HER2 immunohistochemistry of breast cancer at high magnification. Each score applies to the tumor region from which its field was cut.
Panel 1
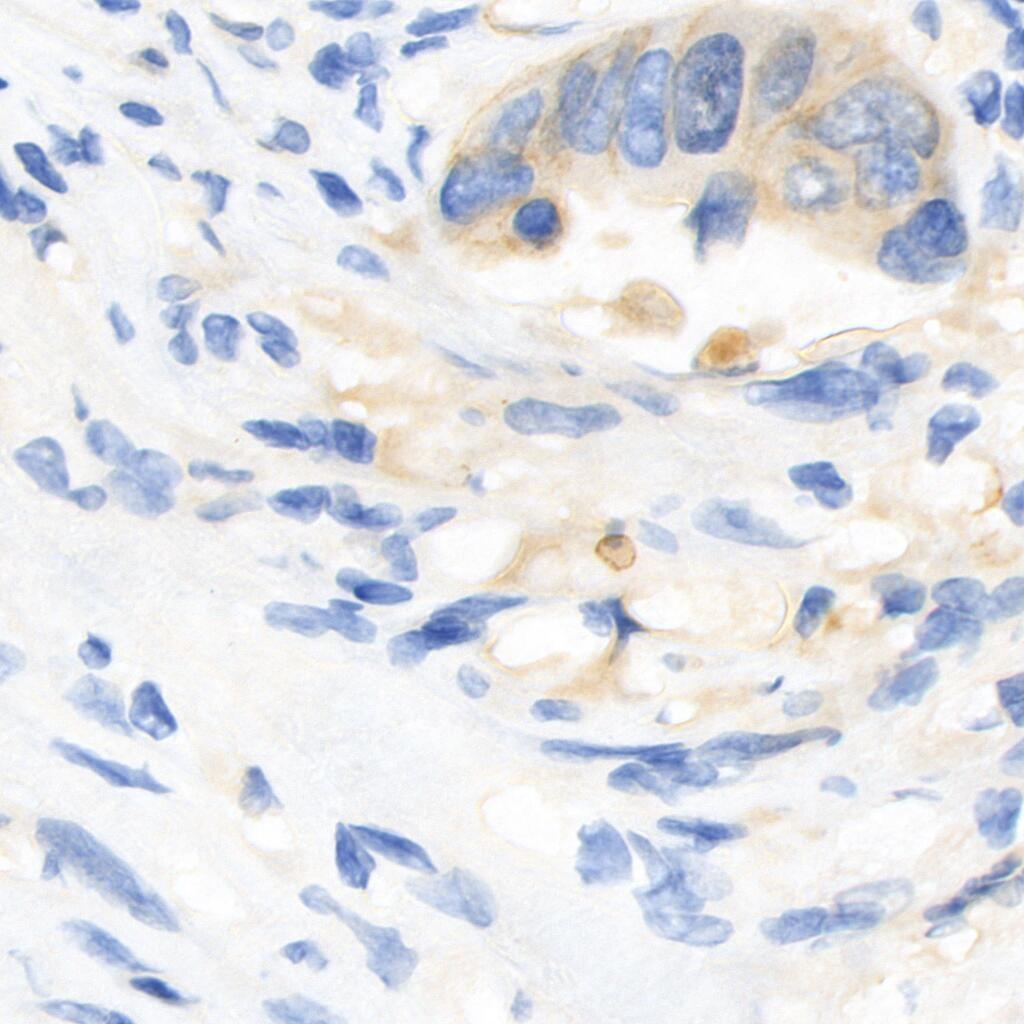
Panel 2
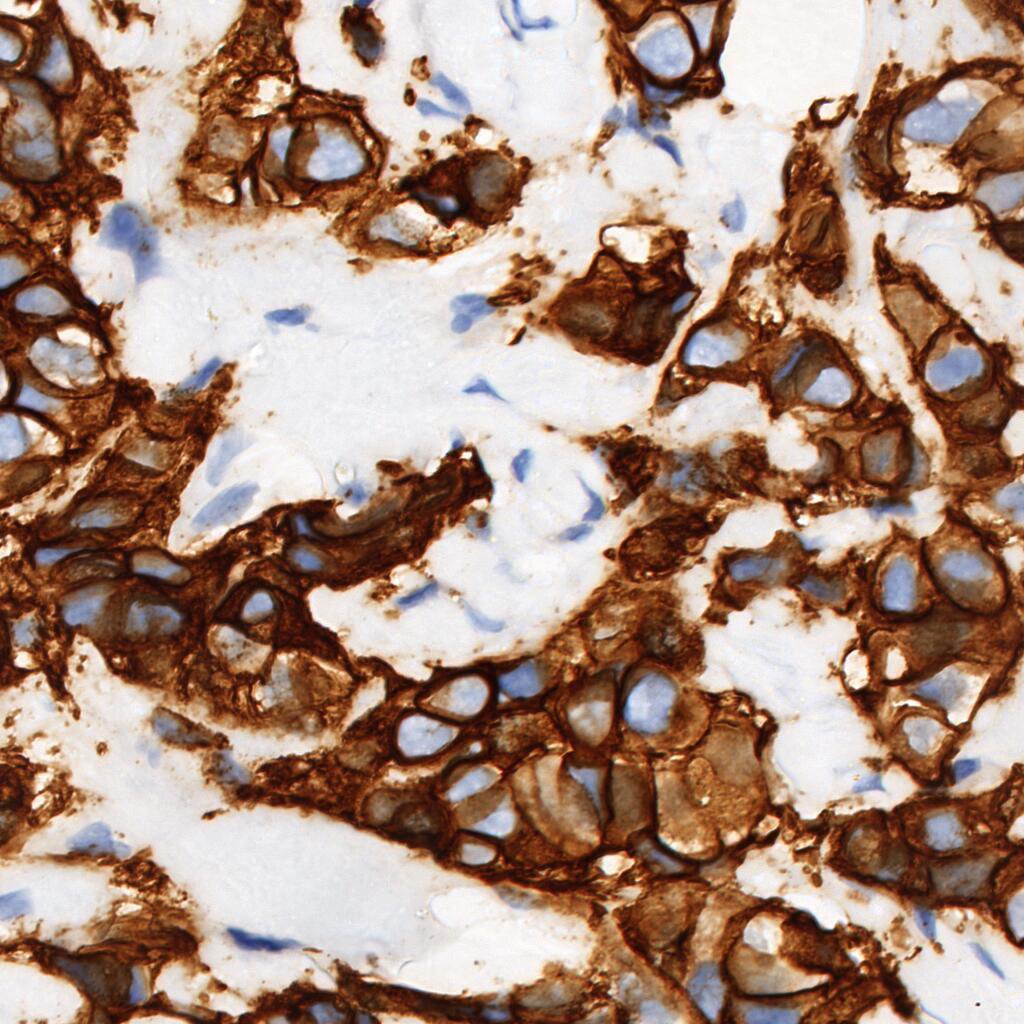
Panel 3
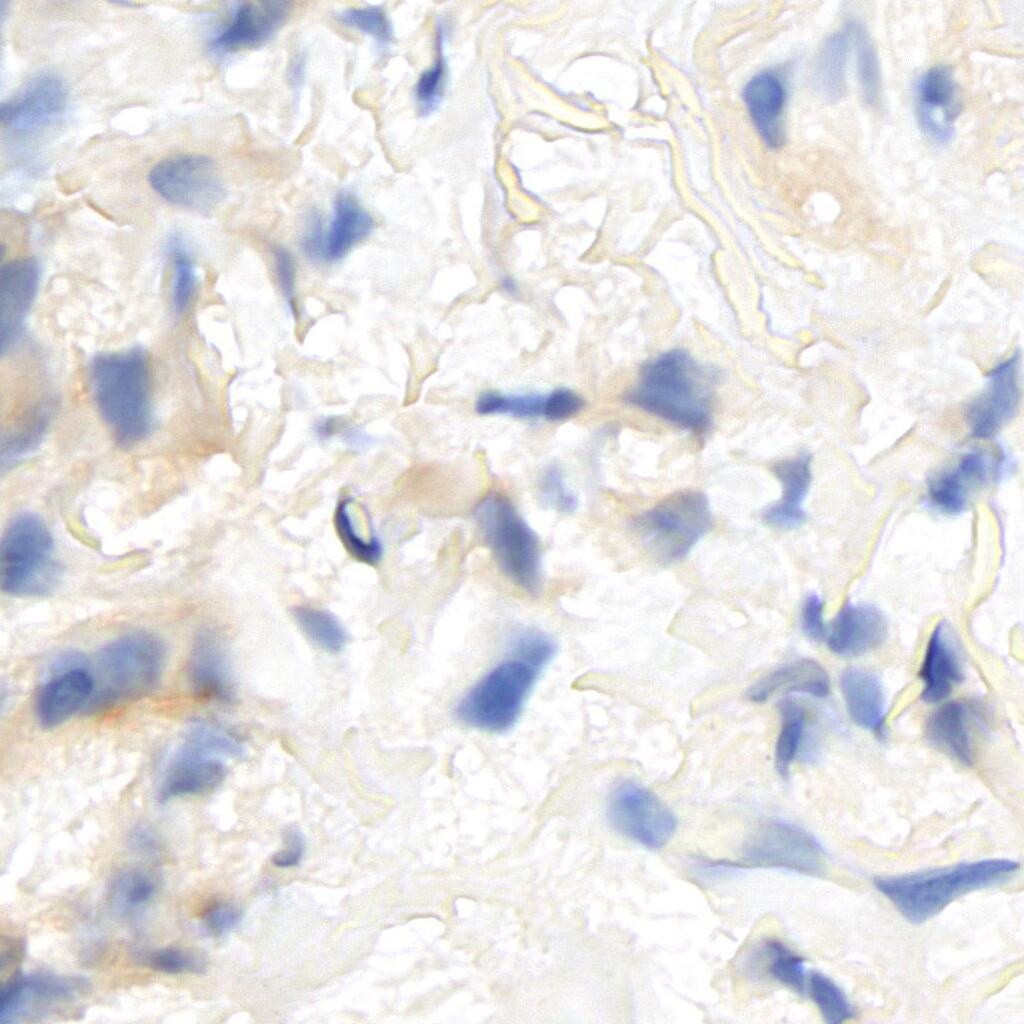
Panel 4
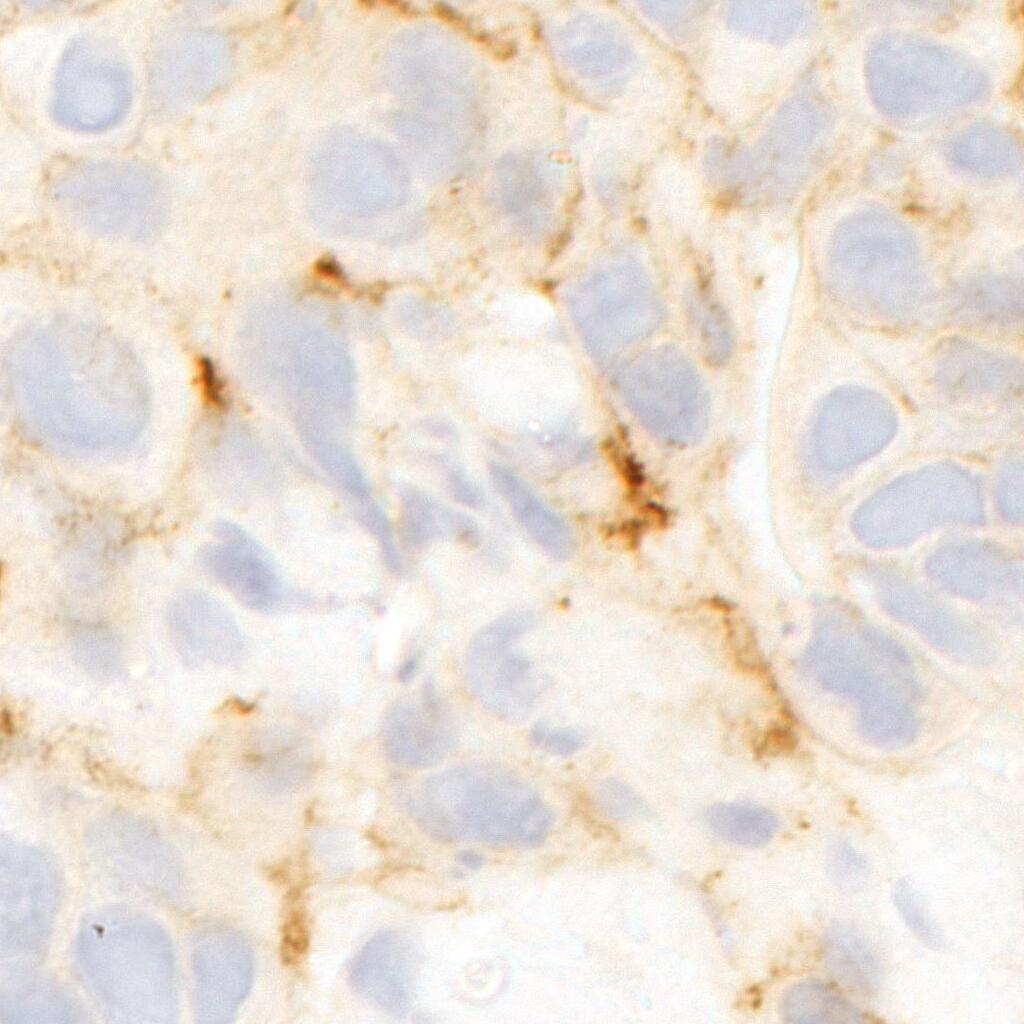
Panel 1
The region is negative for HER2 by immunohistochemistry (score 0). One field does not decide a patient's score, which is read over all tumor cells in the specimen.
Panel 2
The region scores 3+, which is positive.
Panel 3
Region's HER2 IHC score: 0, negative.
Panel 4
The region is negative for HER2 by immunohistochemistry (score 1+).